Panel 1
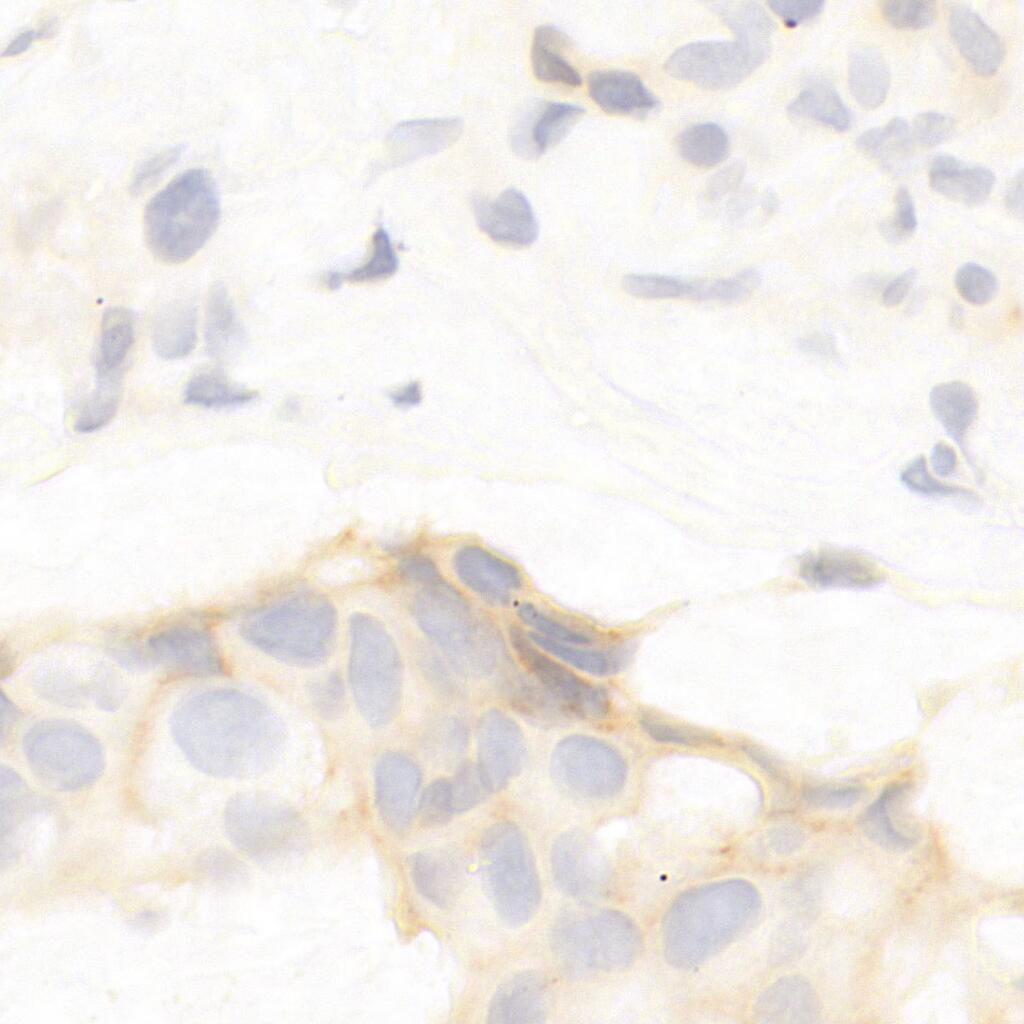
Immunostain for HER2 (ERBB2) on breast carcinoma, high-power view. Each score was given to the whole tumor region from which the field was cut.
IHC score of the tumor region: 0
Interpretation: negative
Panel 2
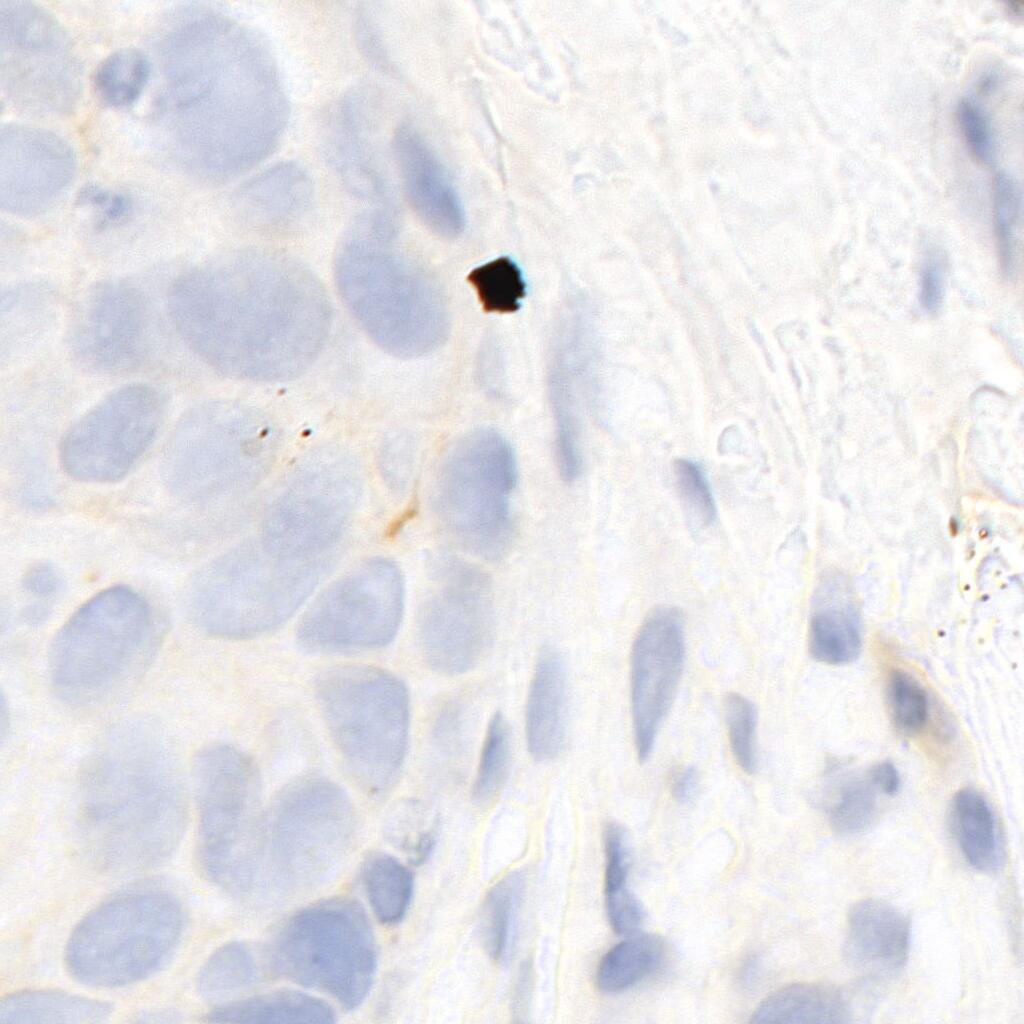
Region's HER2 IHC score: 0
Interpretation: negative